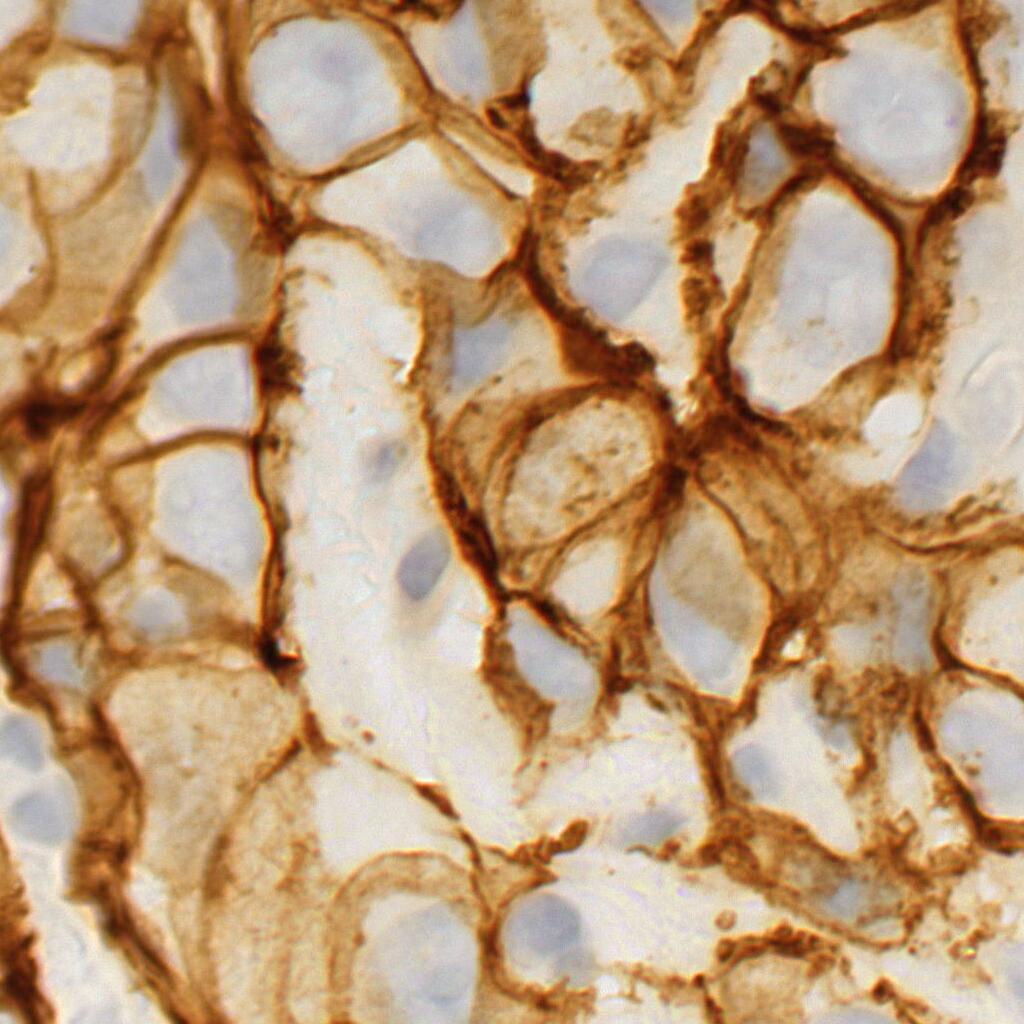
Breast cancer tissue stained for HER2.
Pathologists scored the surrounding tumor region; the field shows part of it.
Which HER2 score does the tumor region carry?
Region's HER2 IHC score: 3+, positive.